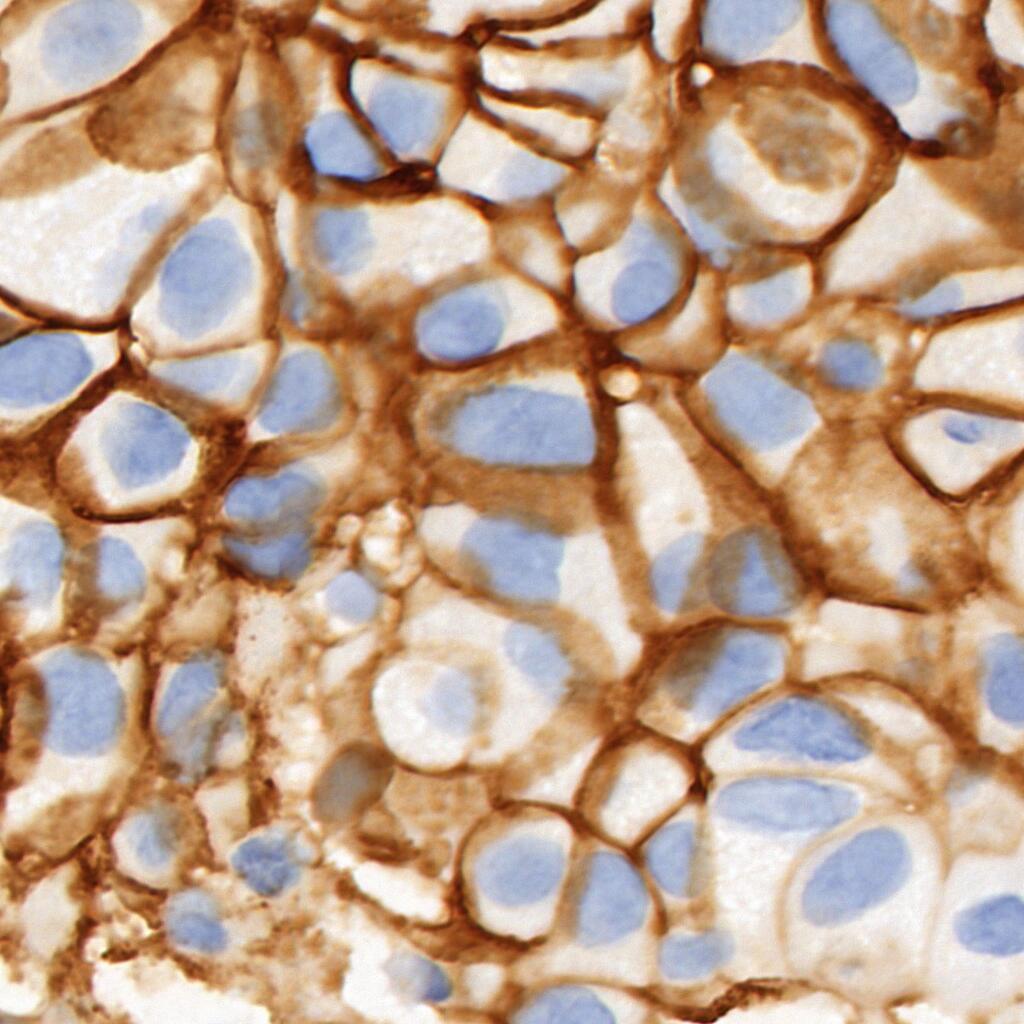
Immunostain for HER2 (ERBB2) on breast carcinoma, high-power view.
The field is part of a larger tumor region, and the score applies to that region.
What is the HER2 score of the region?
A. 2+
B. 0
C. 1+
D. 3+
D. 3+